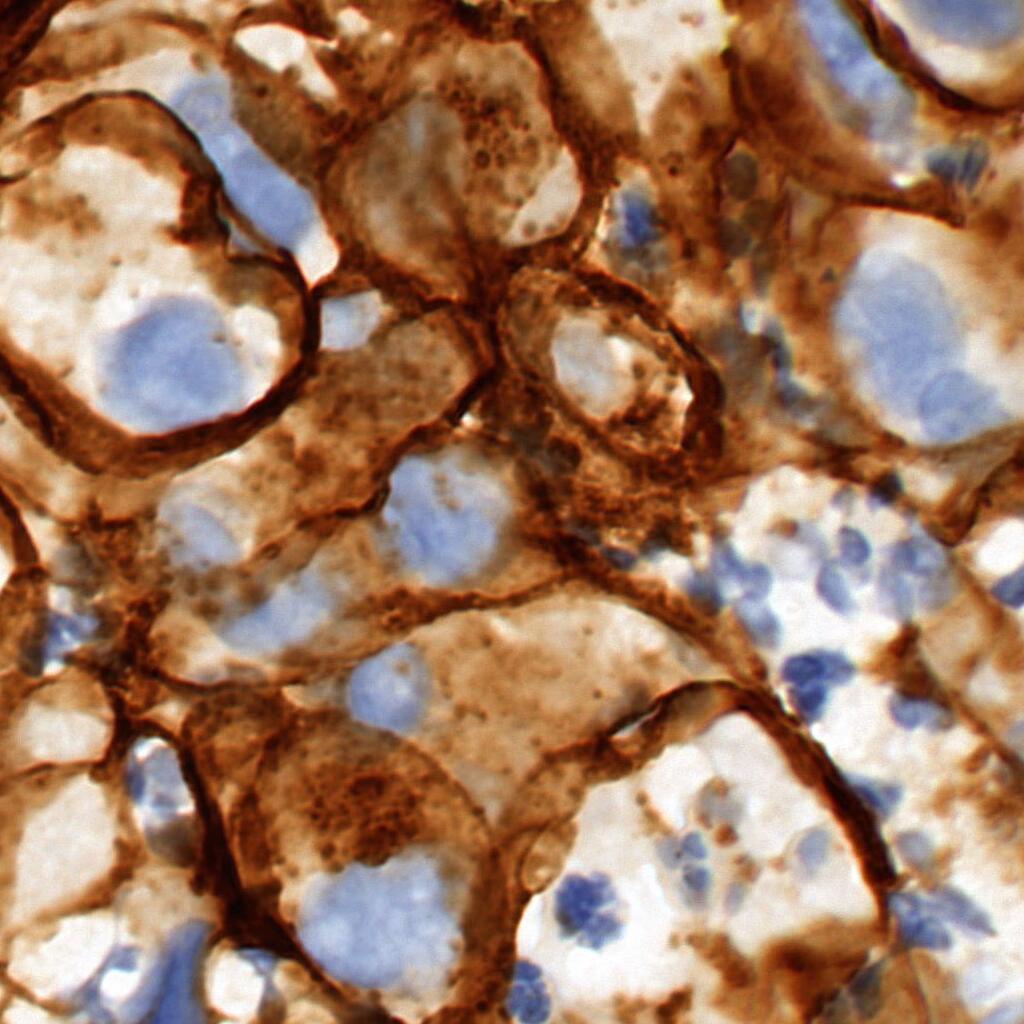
Breast cancer tissue stained for HER2.
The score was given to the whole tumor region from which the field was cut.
The region scores 3+, which is positive. One field does not decide a patient's score, which is read over all tumor cells in the specimen.